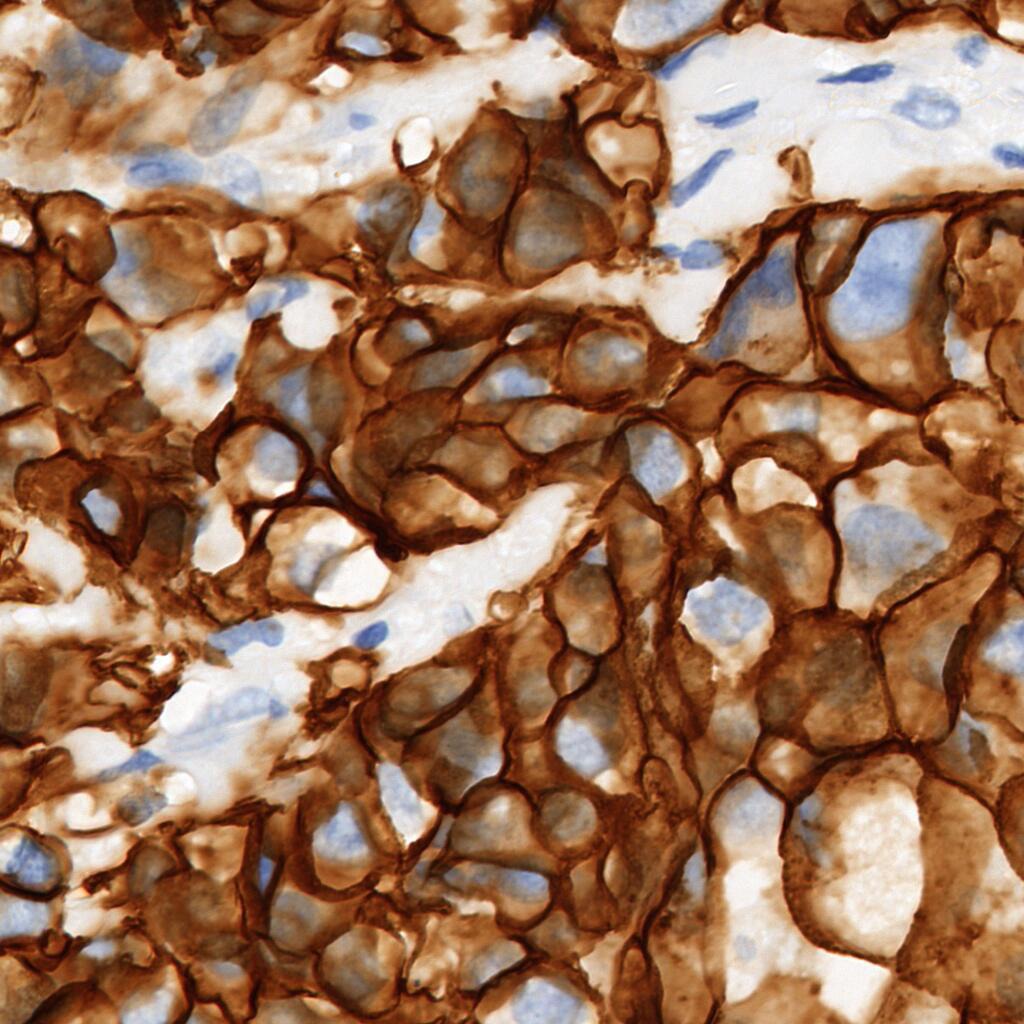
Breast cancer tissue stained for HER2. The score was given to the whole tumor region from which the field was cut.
{"region_her2_score": "3+", "interpretation": "positive"}